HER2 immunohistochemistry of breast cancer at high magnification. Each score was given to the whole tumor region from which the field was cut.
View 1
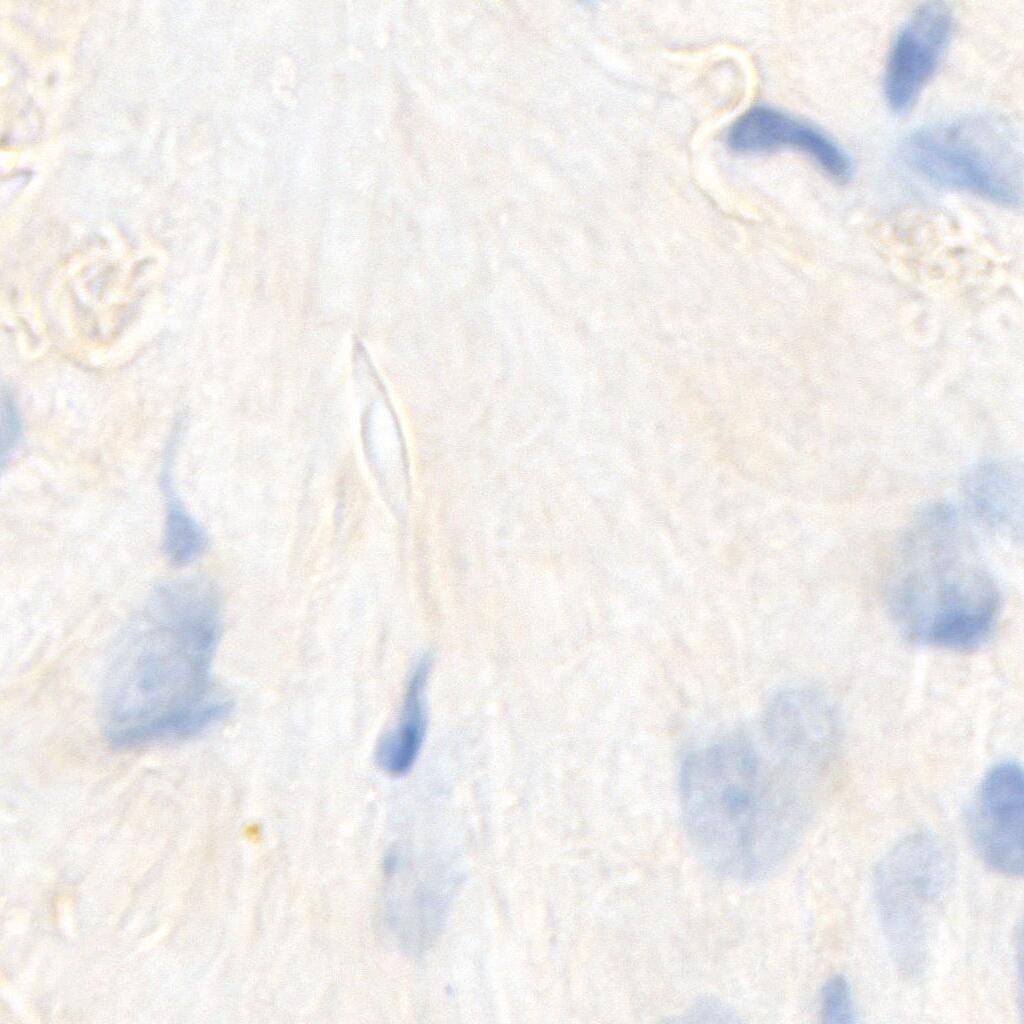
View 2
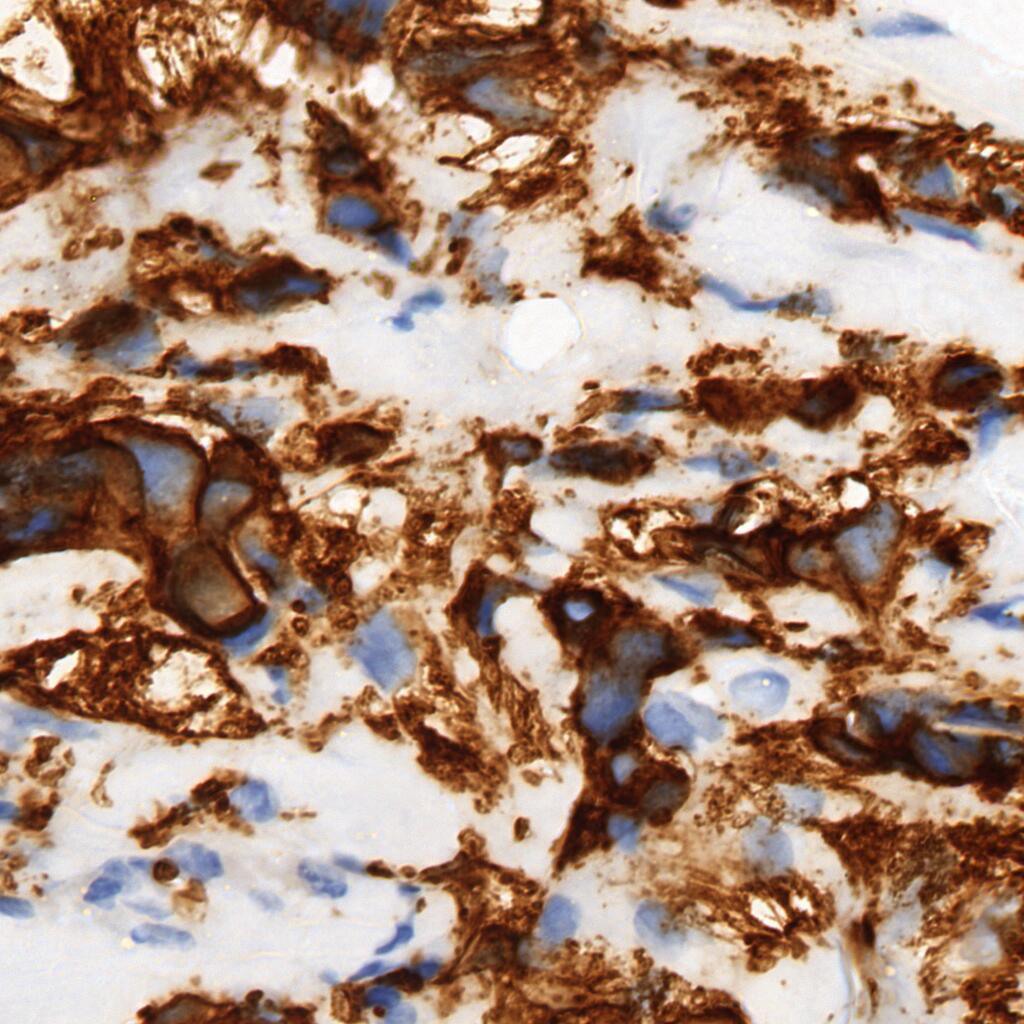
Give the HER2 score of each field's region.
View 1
HER2 score of the region: 0 (negative).
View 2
HER2 score of the region: 3+, positive. This score means strong, complete circumferential membrane staining in more than 10% of tumor cells.